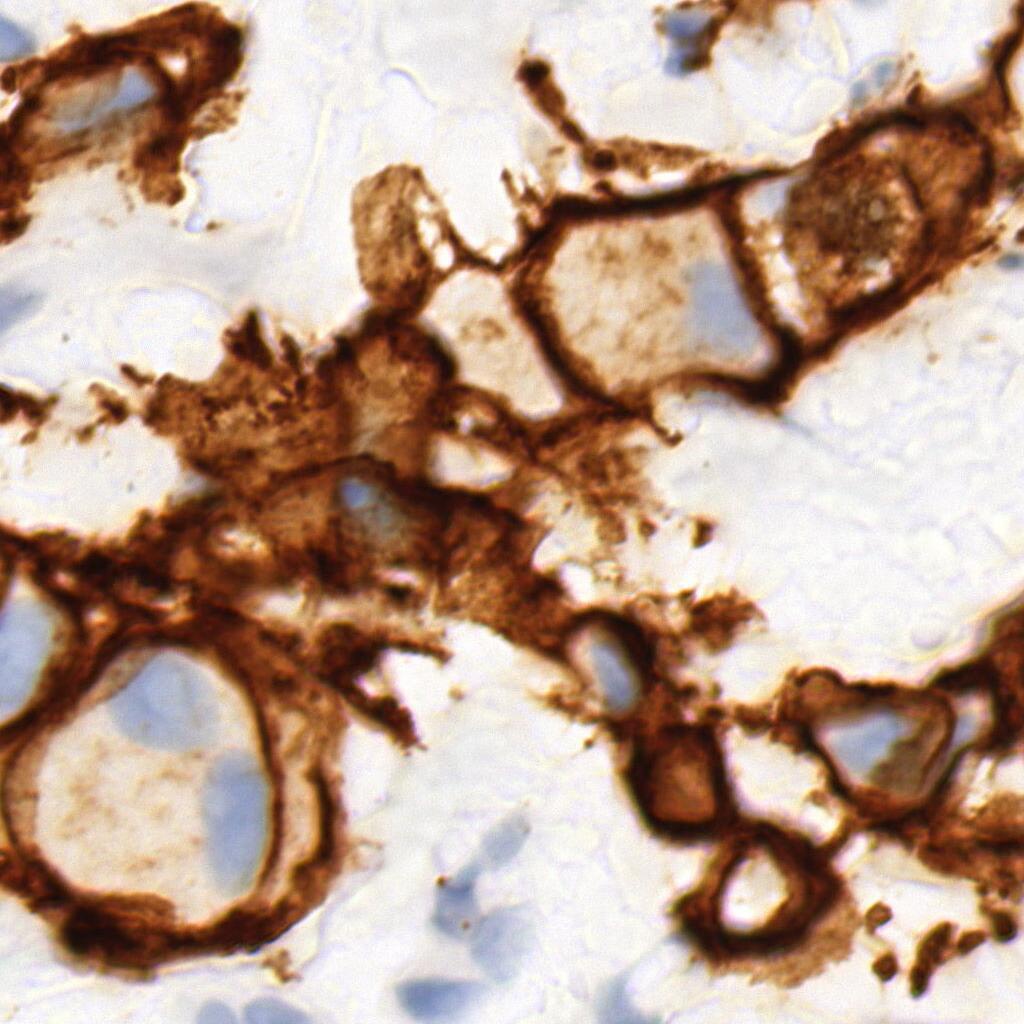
Breast cancer tissue stained for HER2.
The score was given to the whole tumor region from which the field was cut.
IHC score of the tumor region: 3+
Interpretation: positive